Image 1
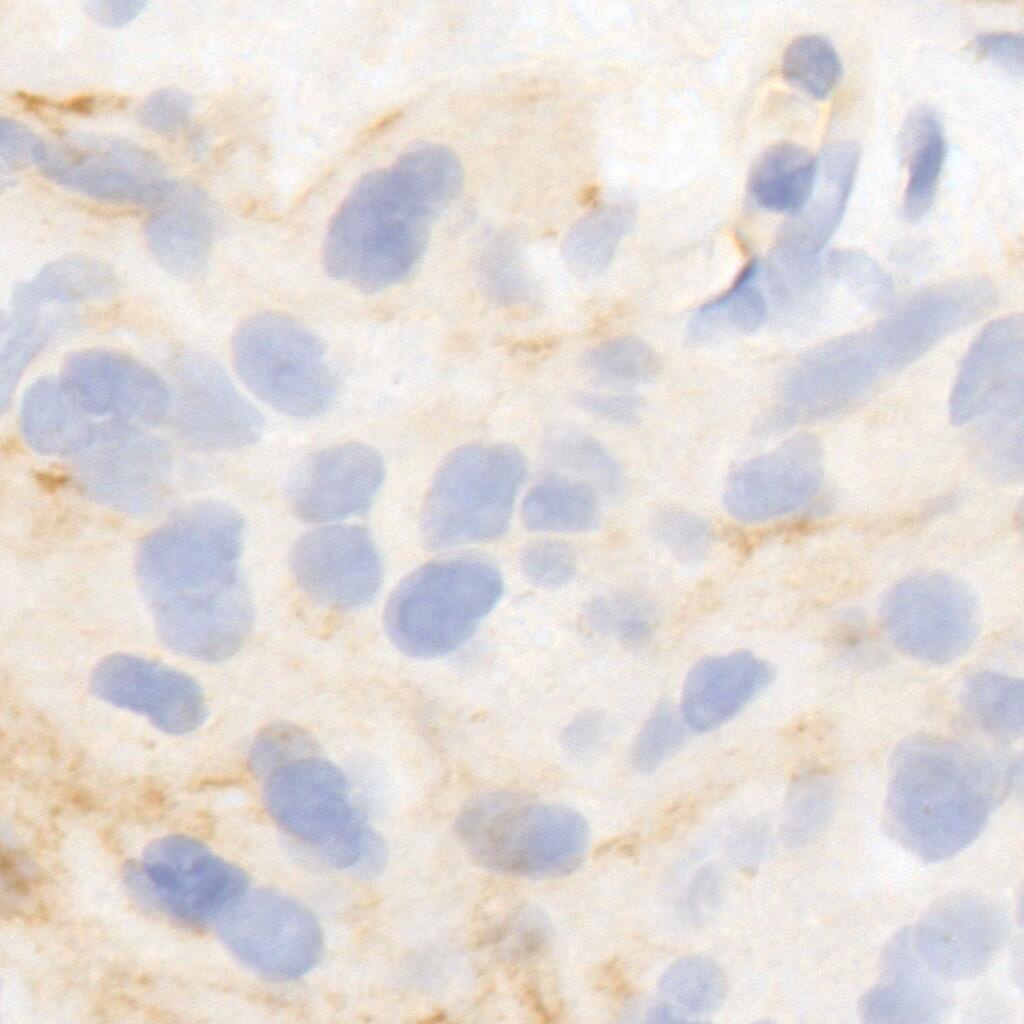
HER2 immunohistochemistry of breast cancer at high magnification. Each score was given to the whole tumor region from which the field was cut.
{"region_her2_score": "1+", "interpretation": "negative"}
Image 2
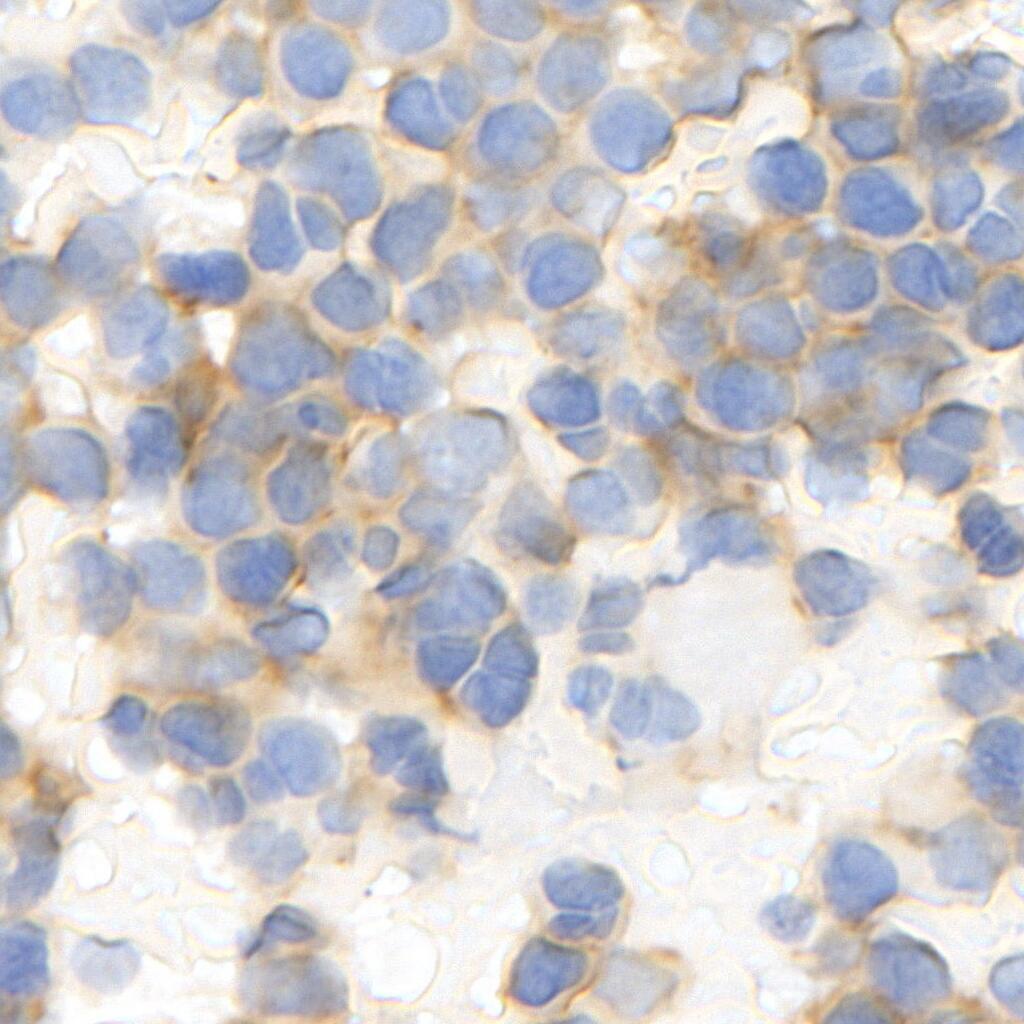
{"region_her2_score": "1+", "interpretation": "negative"}